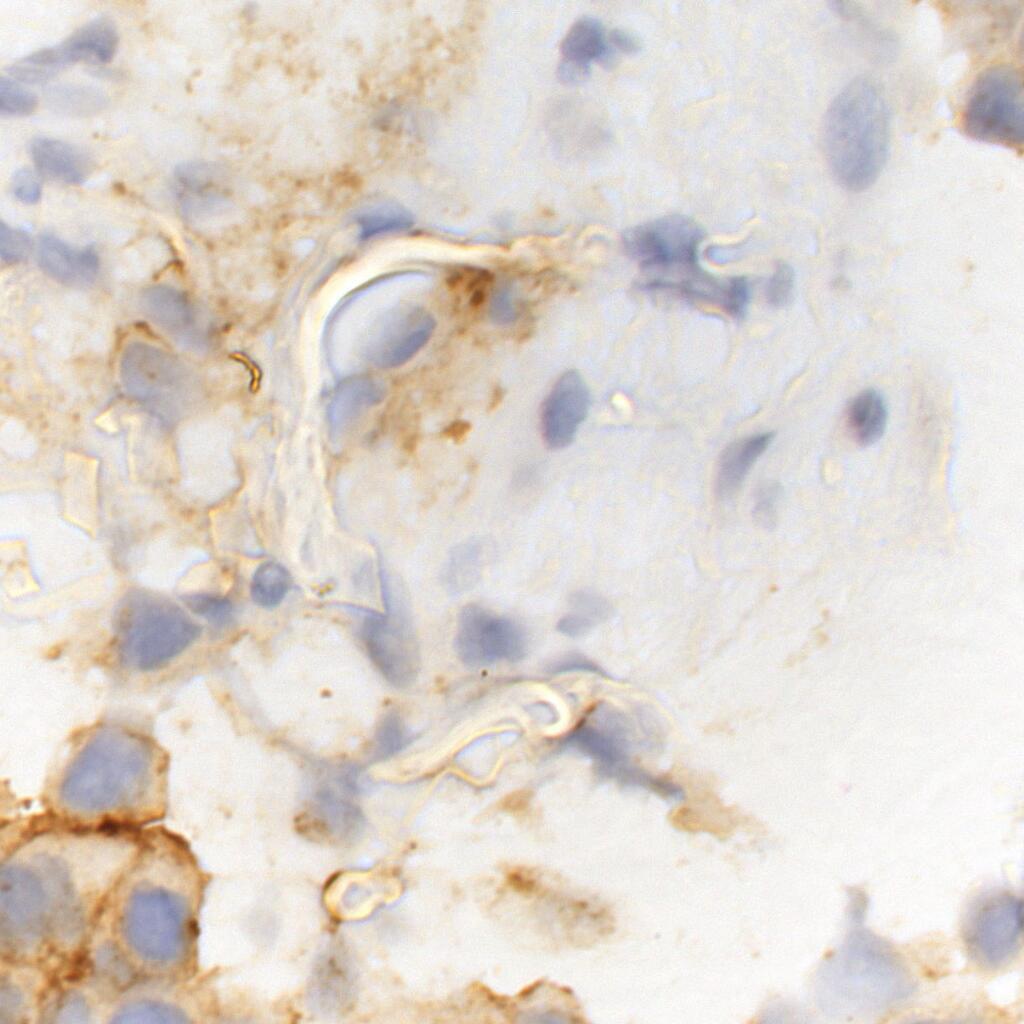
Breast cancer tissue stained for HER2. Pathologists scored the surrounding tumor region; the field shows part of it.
IHC score of the tumor region: 1+, negative.